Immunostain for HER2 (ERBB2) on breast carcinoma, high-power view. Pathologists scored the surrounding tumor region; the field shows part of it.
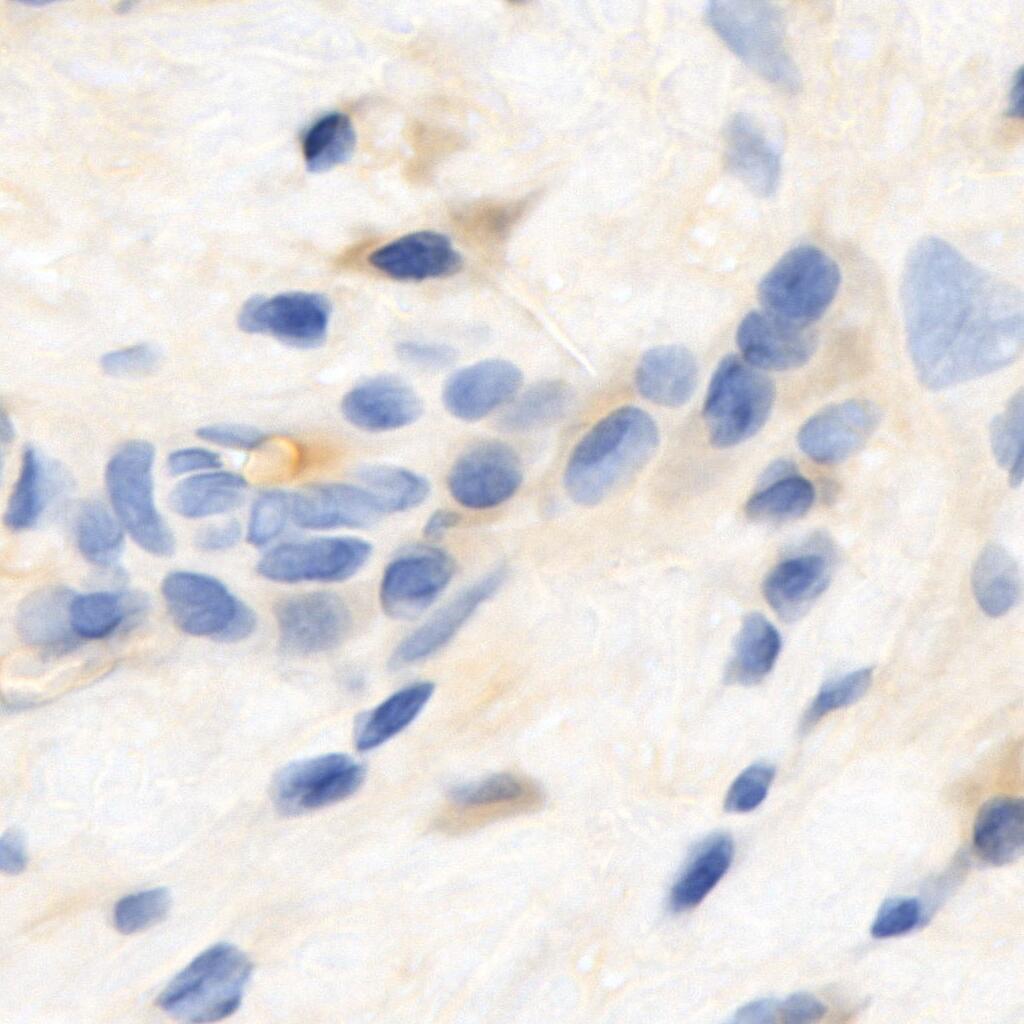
IHC score of the tumor region: 0
Interpretation: negative